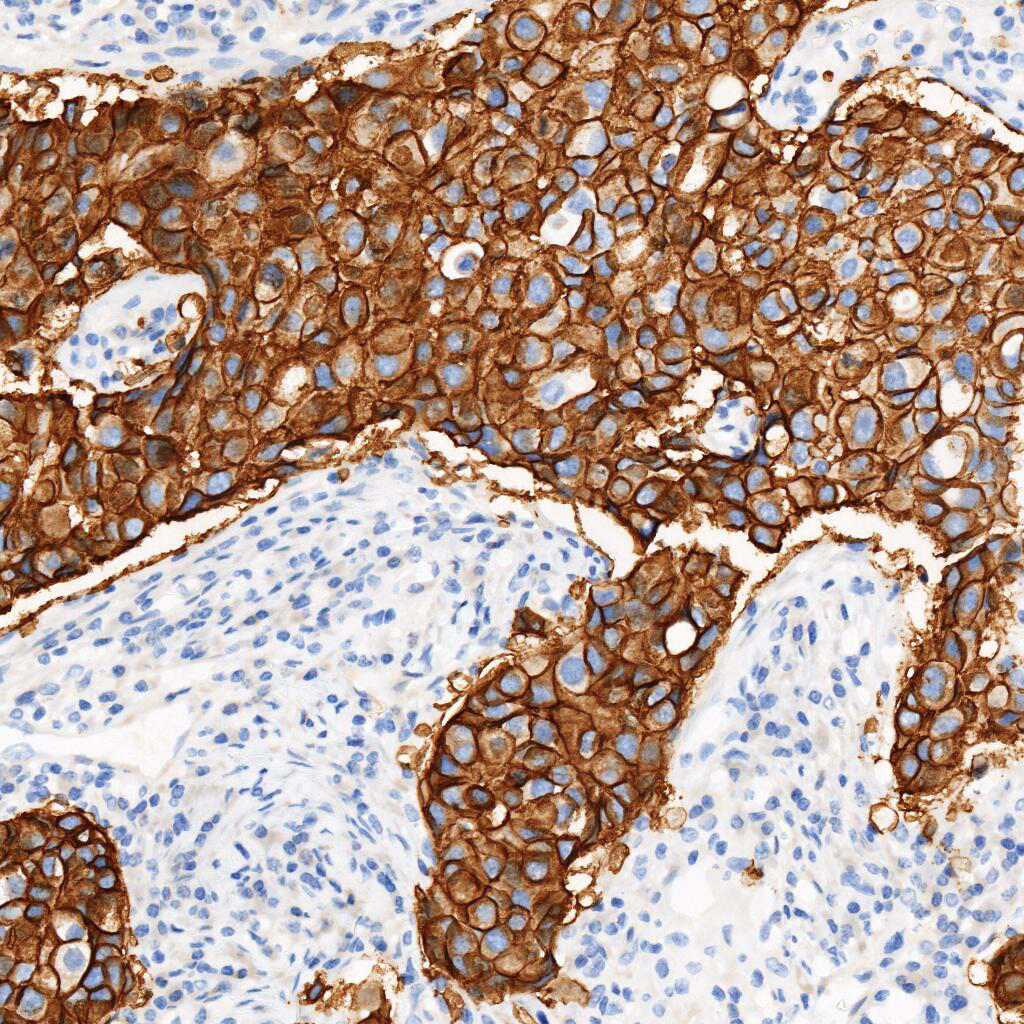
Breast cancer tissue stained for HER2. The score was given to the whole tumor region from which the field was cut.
HER2 score of the region: 3+
Interpretation: positive